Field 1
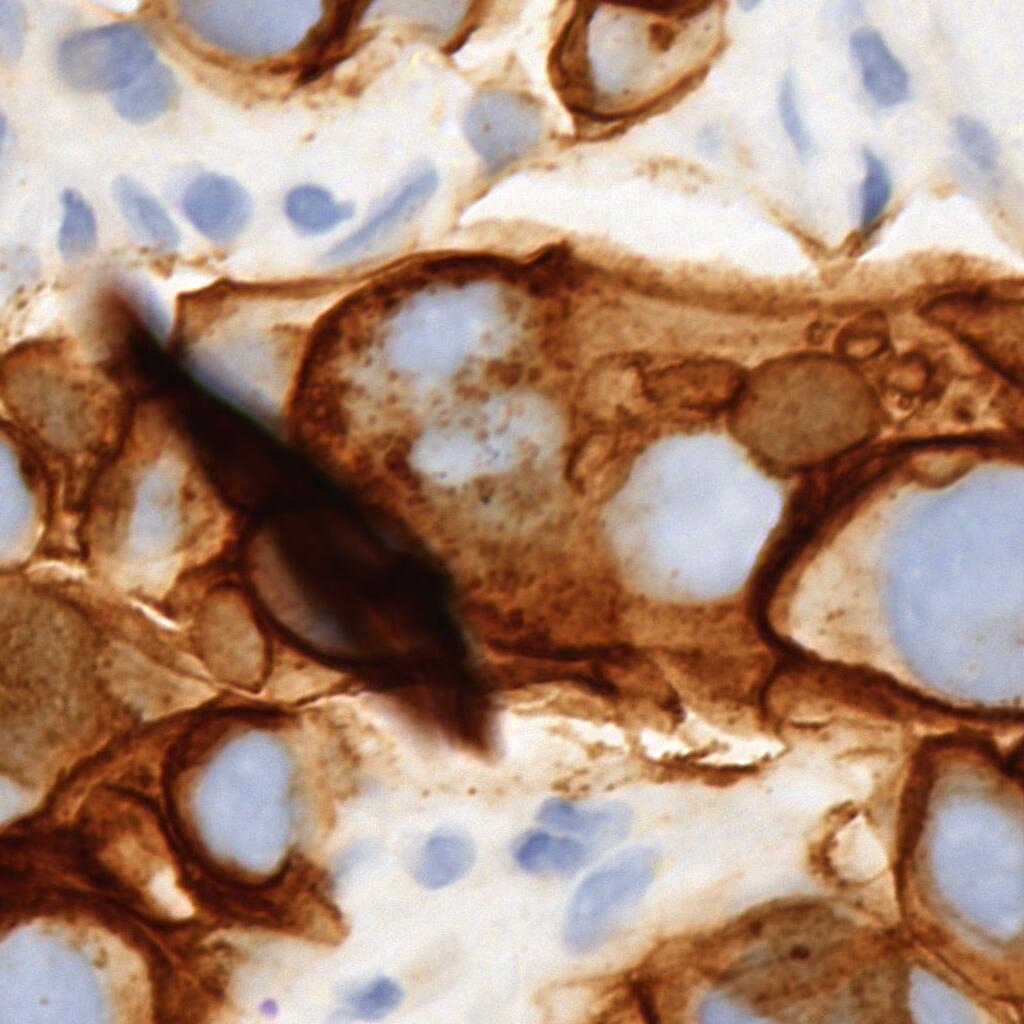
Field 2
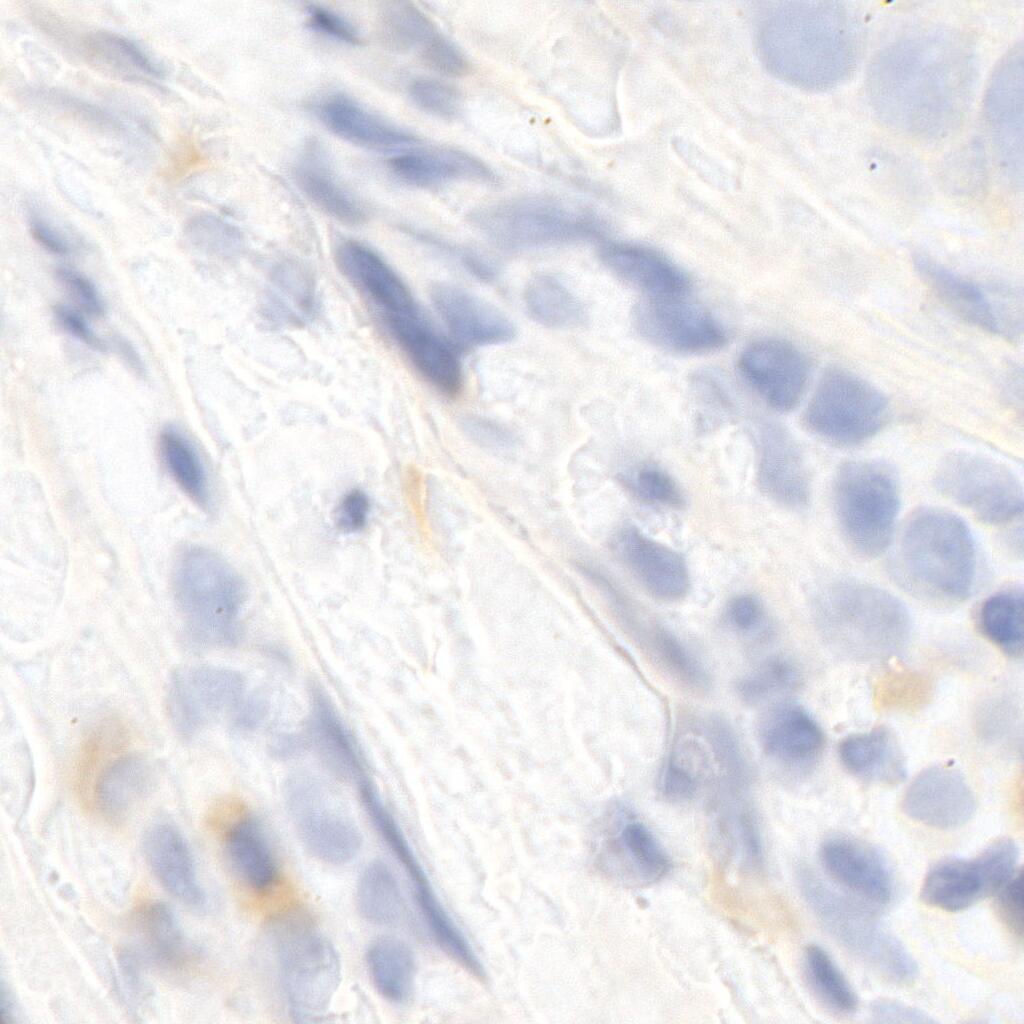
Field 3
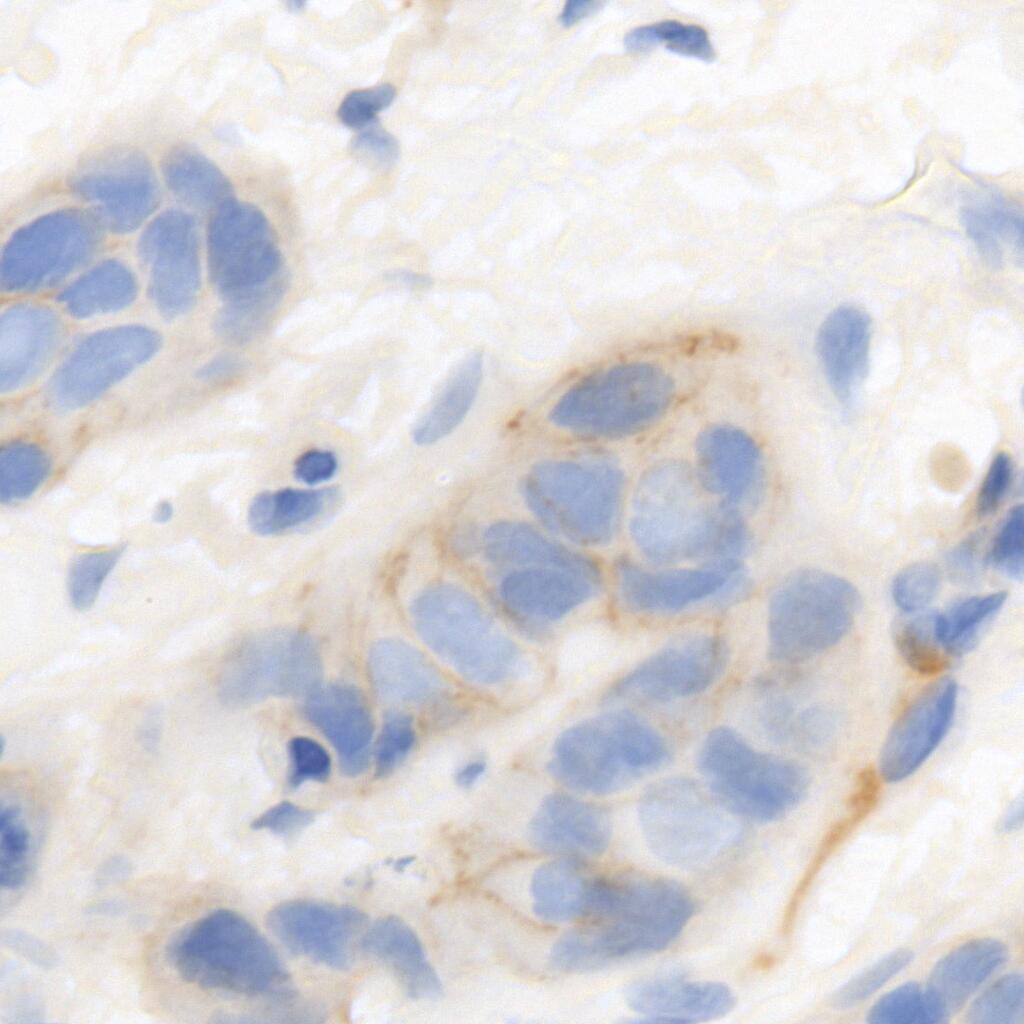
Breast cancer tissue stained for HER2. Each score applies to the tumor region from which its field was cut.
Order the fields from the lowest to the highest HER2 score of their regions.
Field 2 (0), Field 3 (1+), Field 1 (3+).
Field 1: positive.
Field 2: negative.
Field 3: negative.